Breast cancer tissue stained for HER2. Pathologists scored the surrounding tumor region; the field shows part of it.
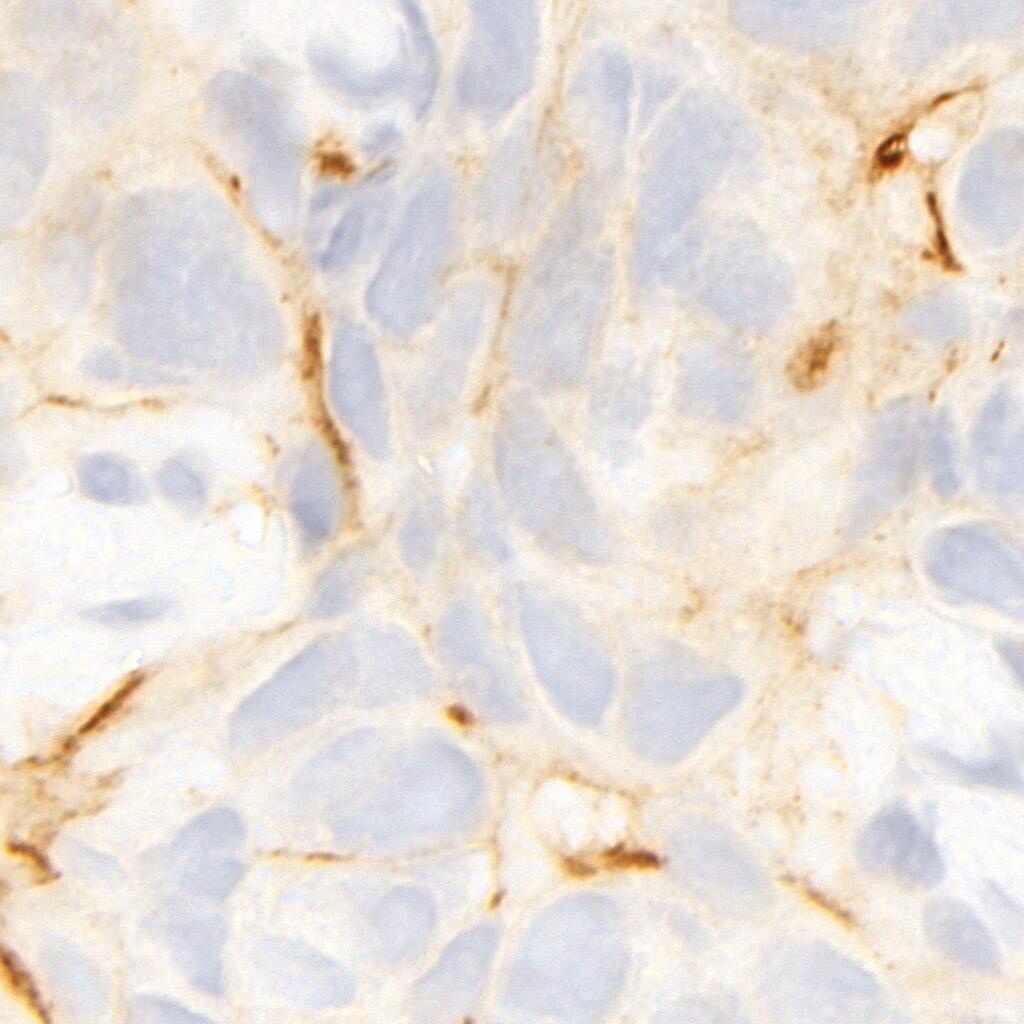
Region's HER2 IHC score: 1+
Interpretation: negative